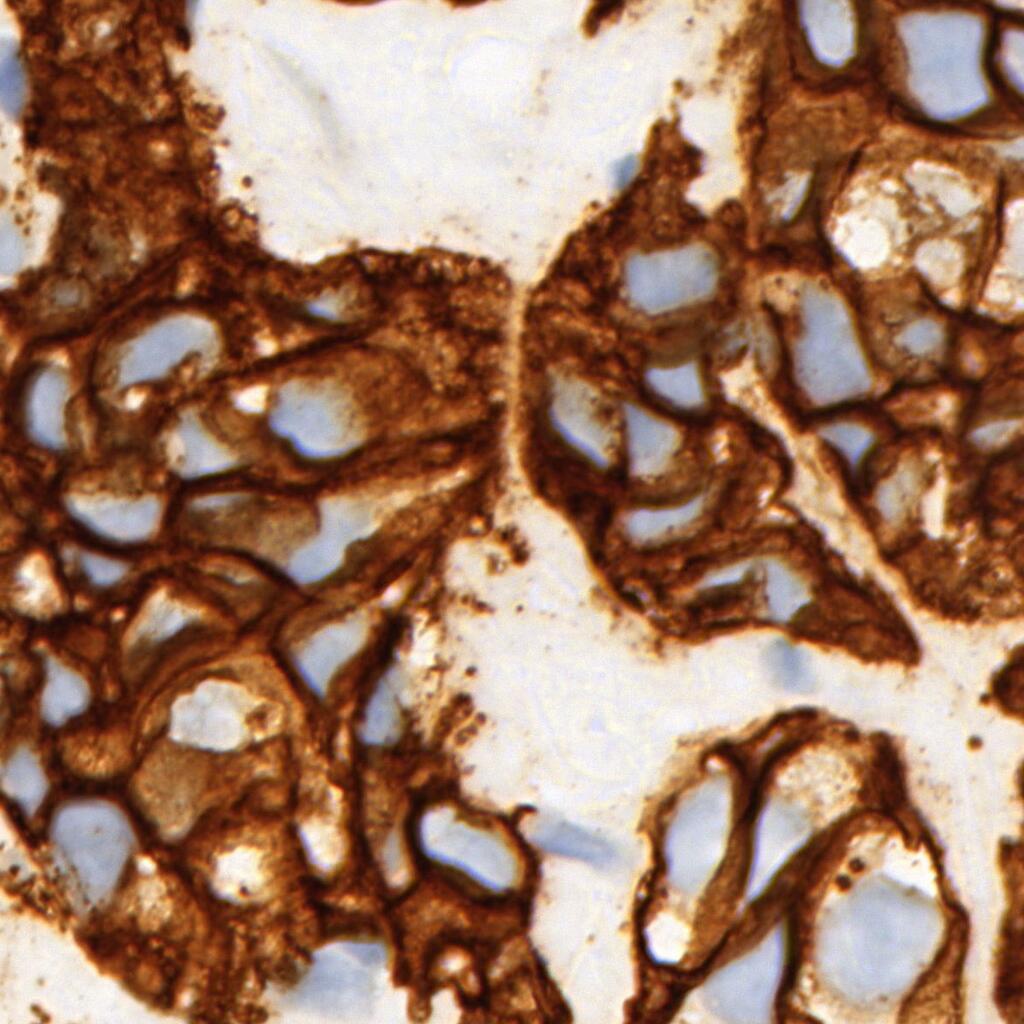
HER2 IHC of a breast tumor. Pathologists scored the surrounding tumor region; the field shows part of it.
The region scores 3+, which is positive.